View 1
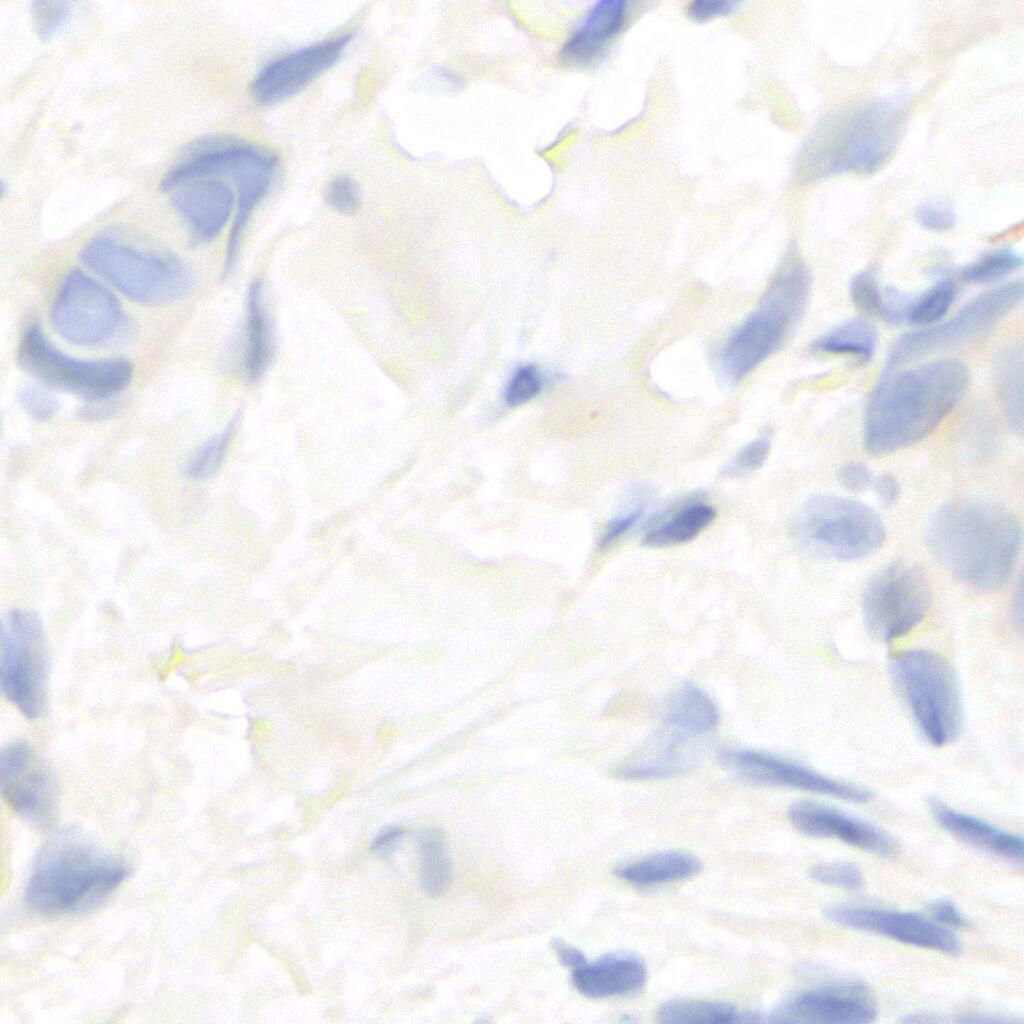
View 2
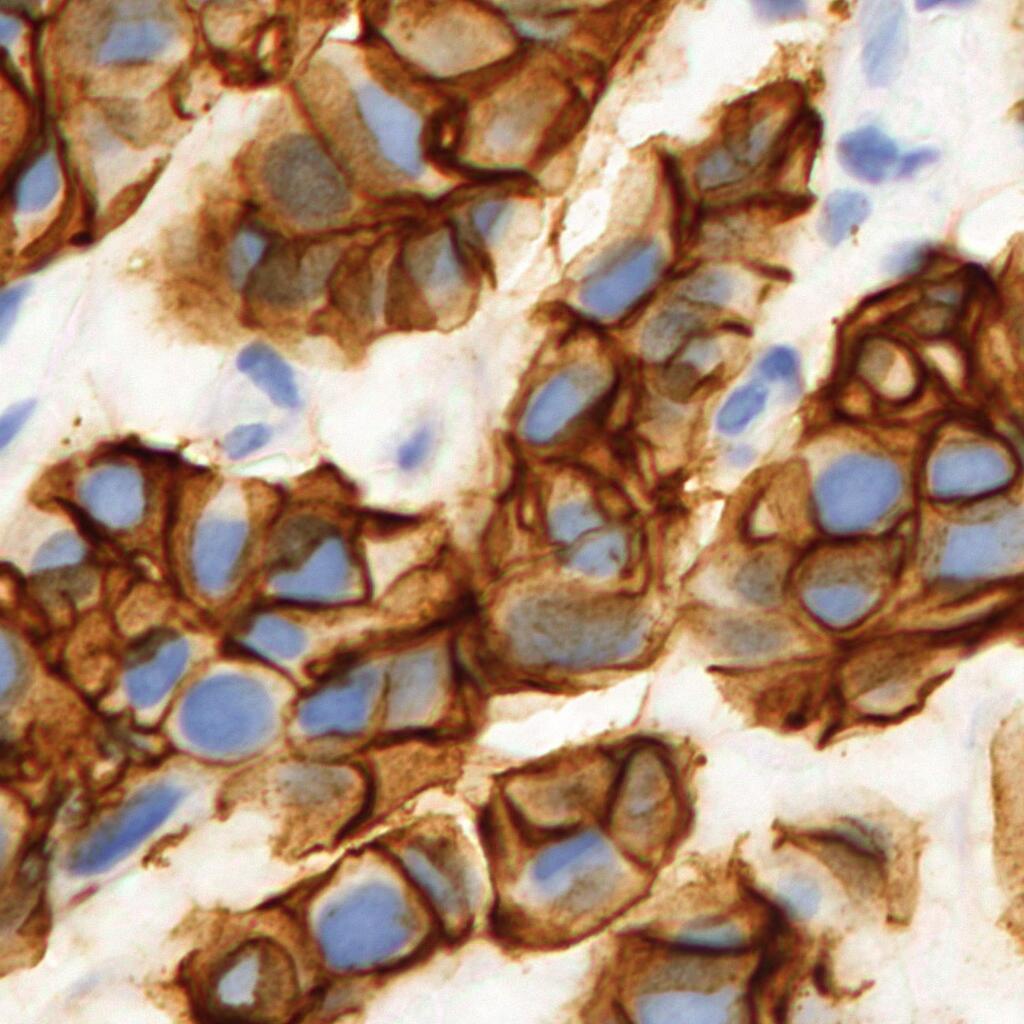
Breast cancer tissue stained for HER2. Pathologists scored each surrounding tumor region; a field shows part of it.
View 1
The region is negative for HER2 by immunohistochemistry (score 0). A patient's HER2 score is read over the whole tumor, not one field.
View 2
Region's HER2 IHC score: 3+, positive.